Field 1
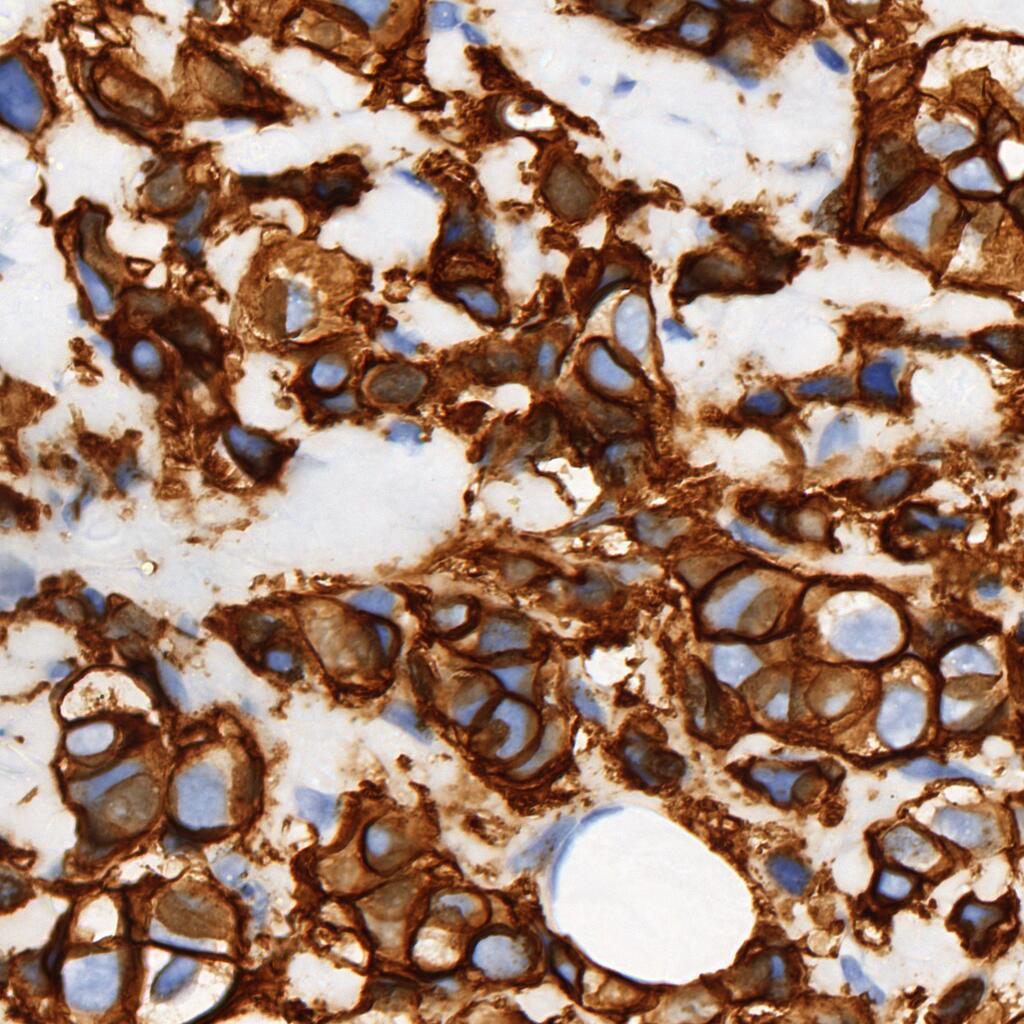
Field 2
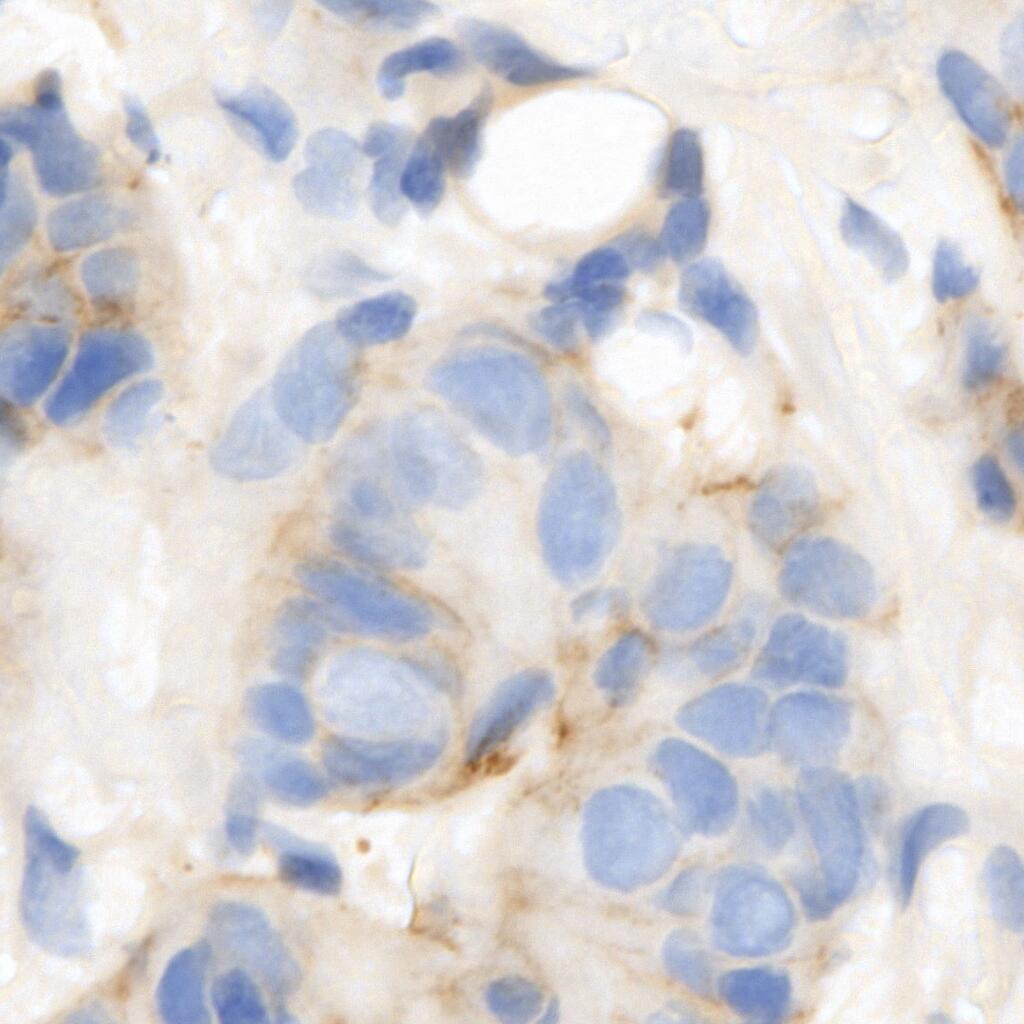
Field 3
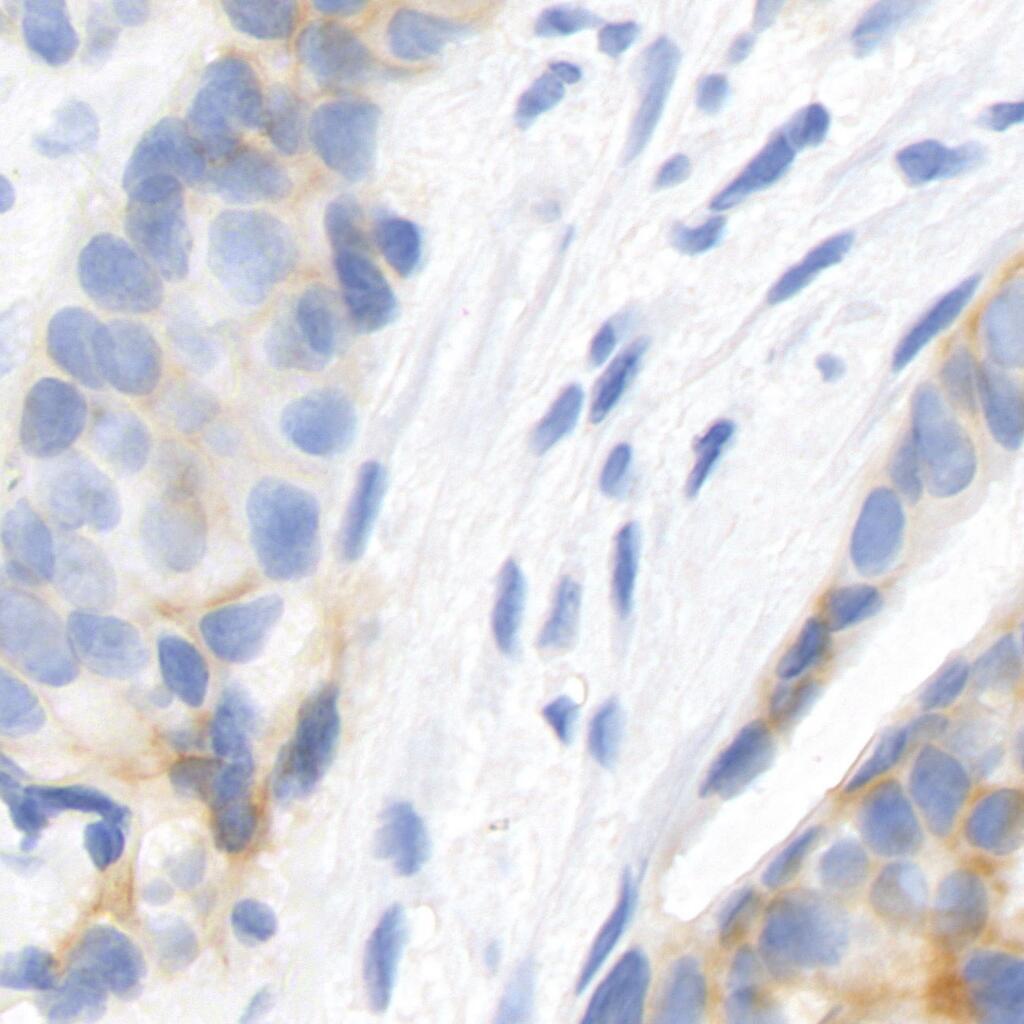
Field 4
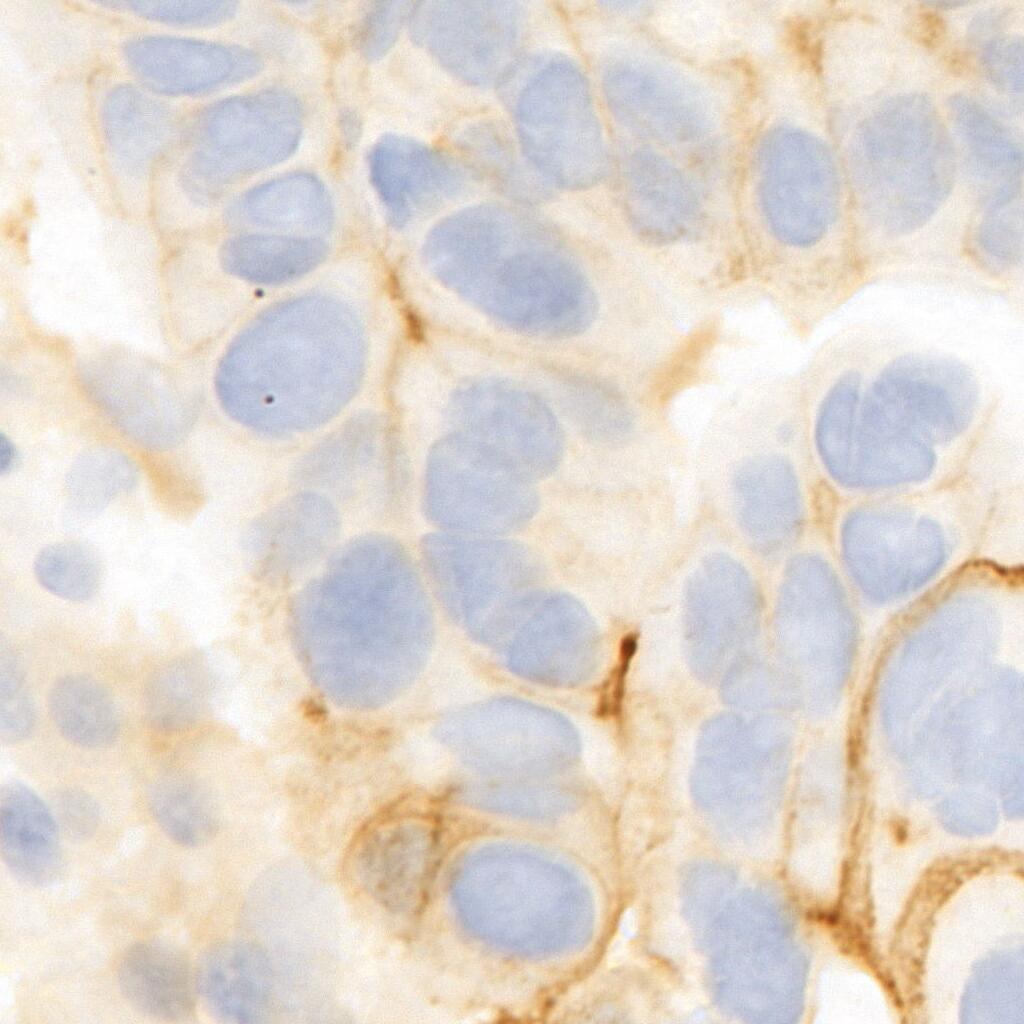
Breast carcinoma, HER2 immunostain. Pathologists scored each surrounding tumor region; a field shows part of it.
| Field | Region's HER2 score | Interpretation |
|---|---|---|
| 1 | 3+ | positive |
| 2 | 1+ | negative |
| 3 | 1+ | negative |
| 4 | 1+ | negative |